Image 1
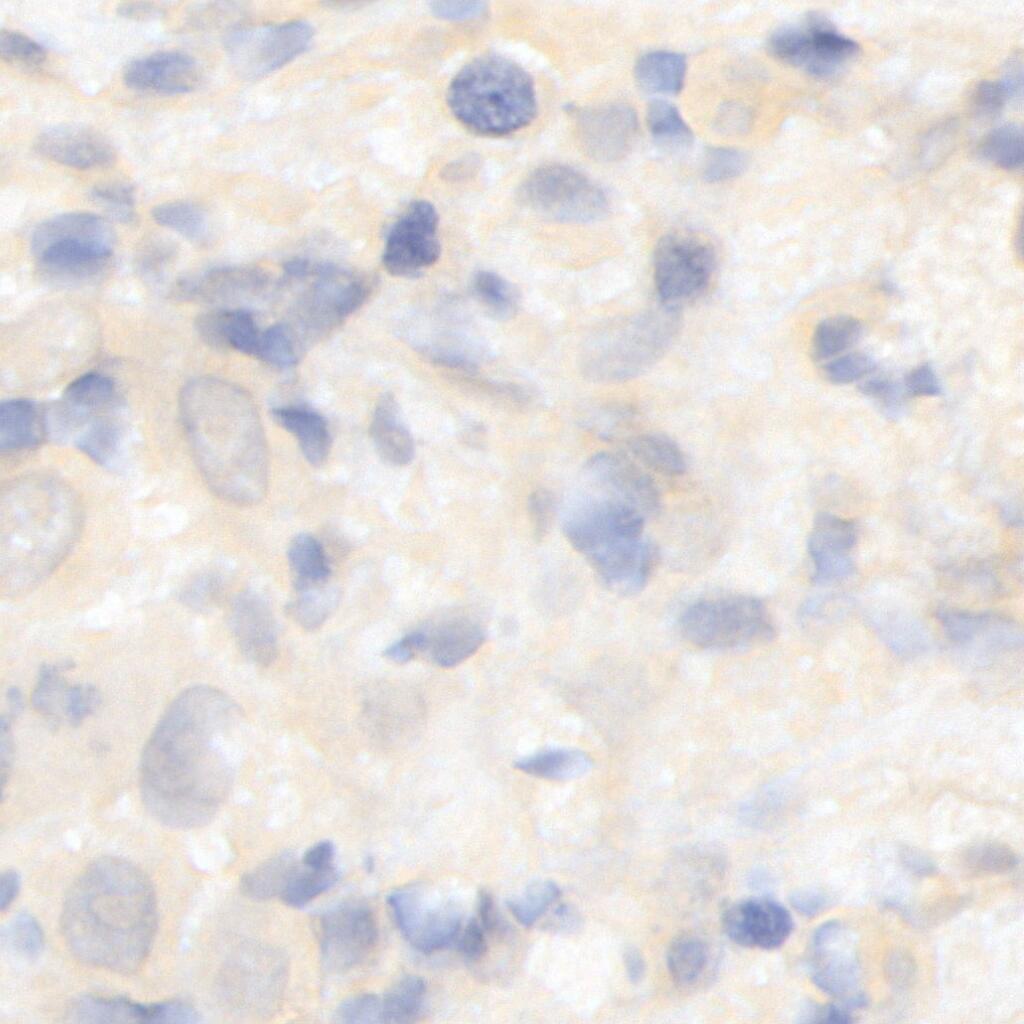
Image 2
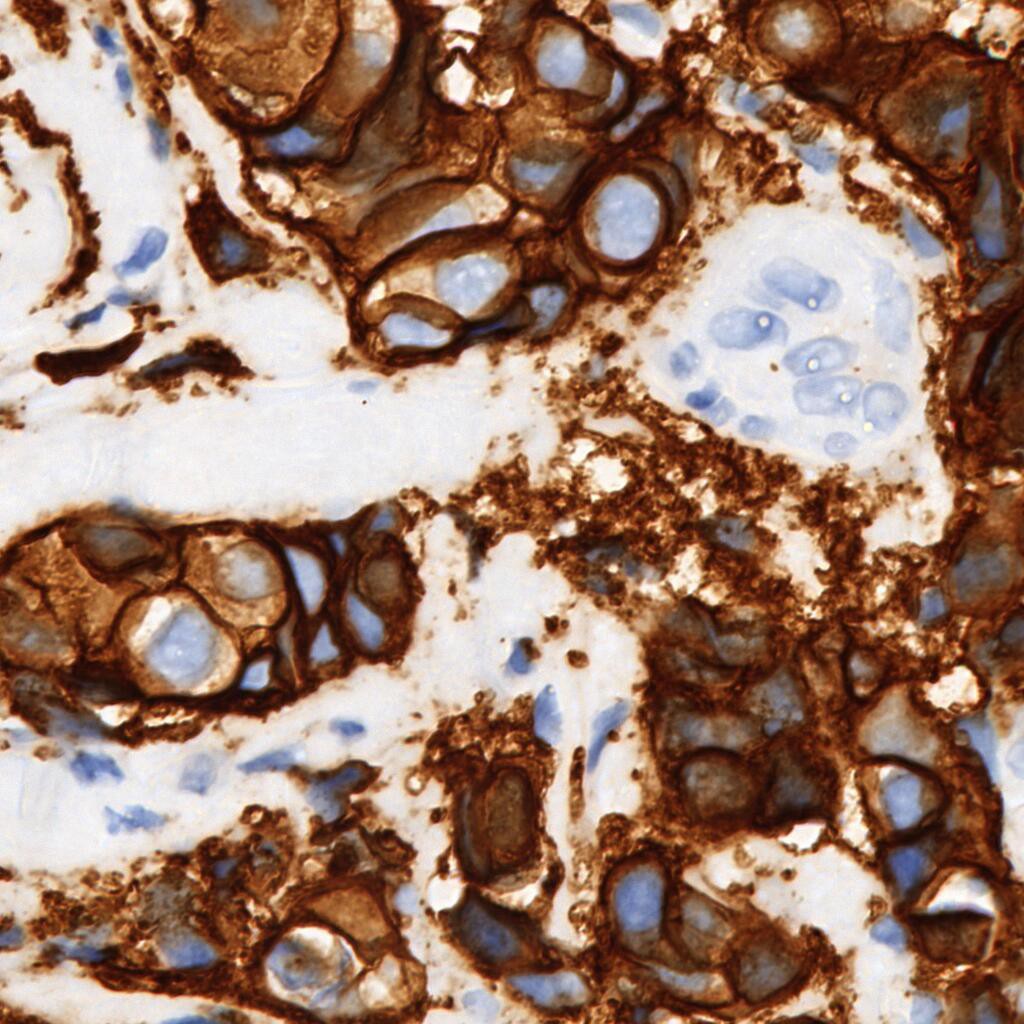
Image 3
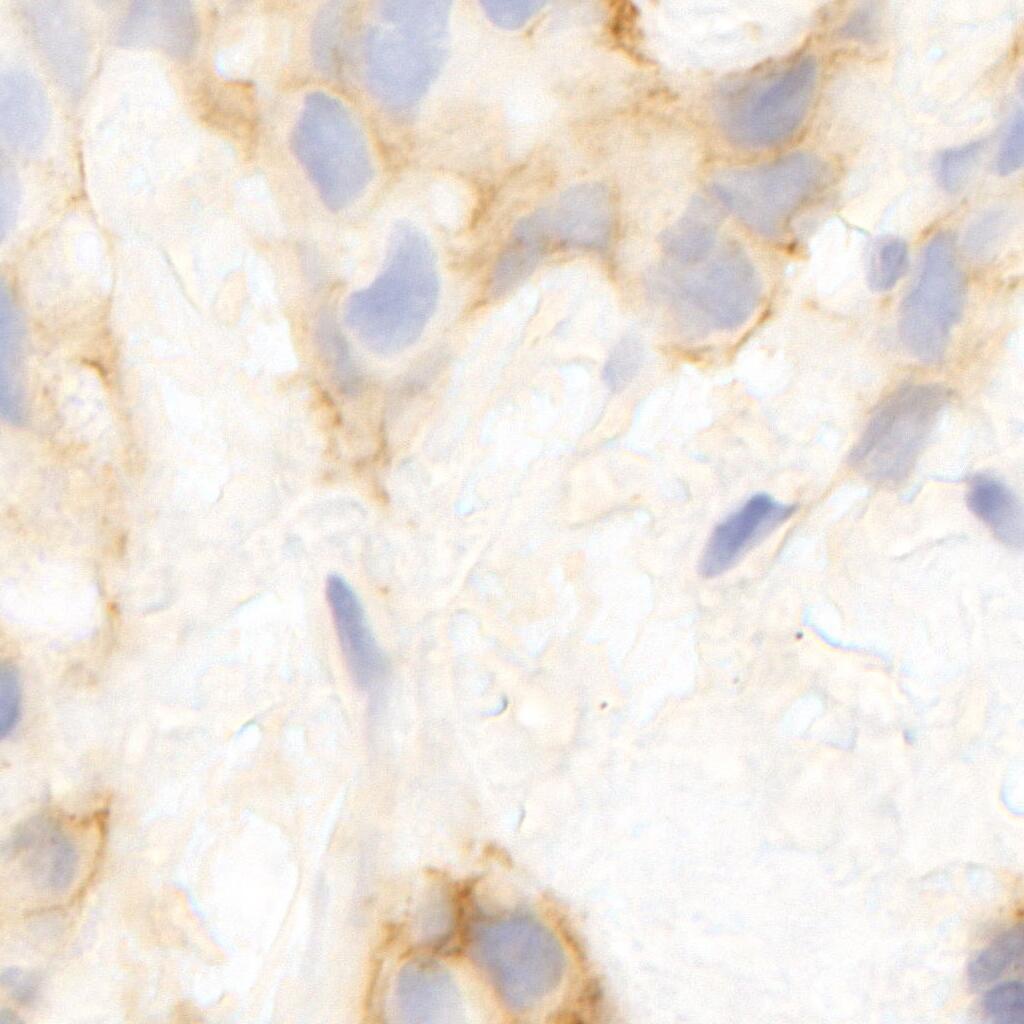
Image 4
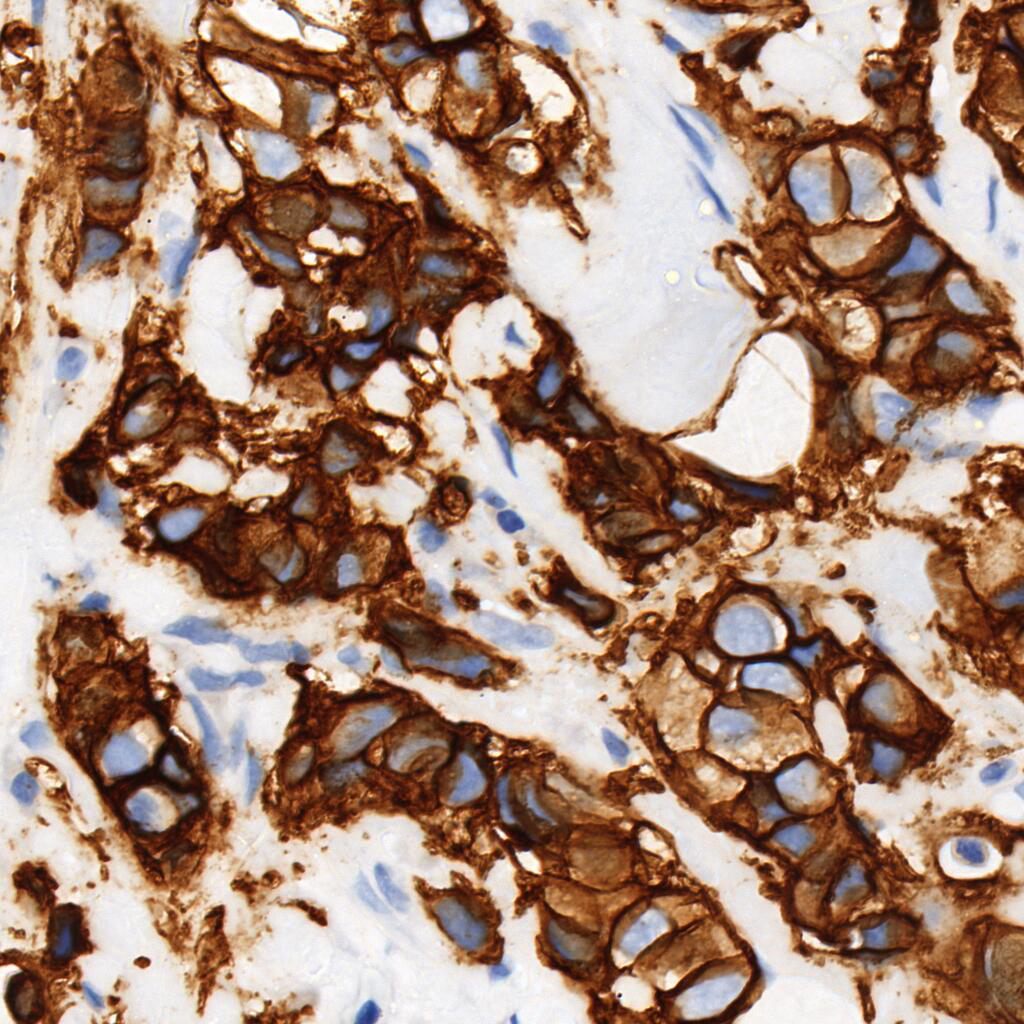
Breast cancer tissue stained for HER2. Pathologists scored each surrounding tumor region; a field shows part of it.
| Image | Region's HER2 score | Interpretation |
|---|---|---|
| 1 | 0 | negative |
| 2 | 3+ | positive |
| 3 | 1+ | negative |
| 4 | 3+ | positive |